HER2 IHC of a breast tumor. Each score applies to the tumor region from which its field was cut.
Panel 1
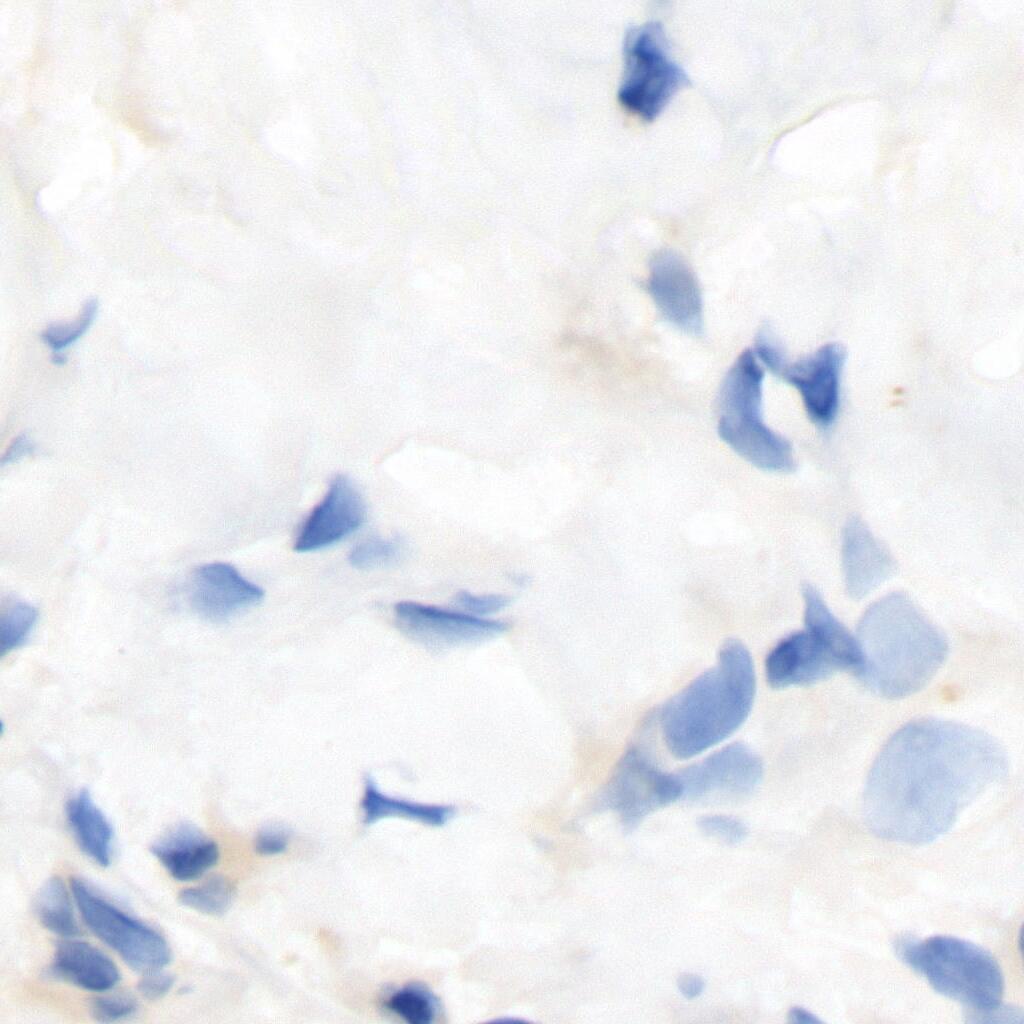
{"region_her2_ihc_score": "0", "interpretation": "negative"}
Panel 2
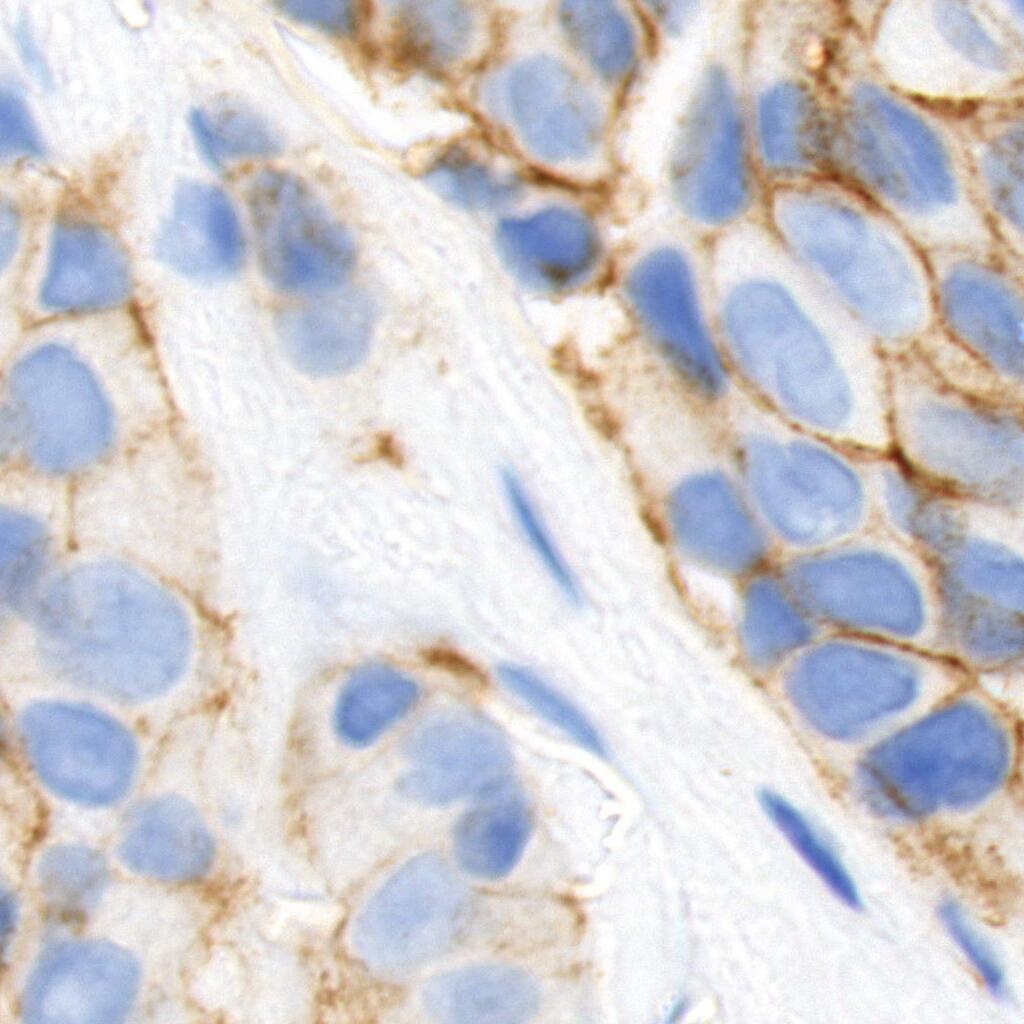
{"region_her2_ihc_score": "2+", "interpretation": "equivocal"}